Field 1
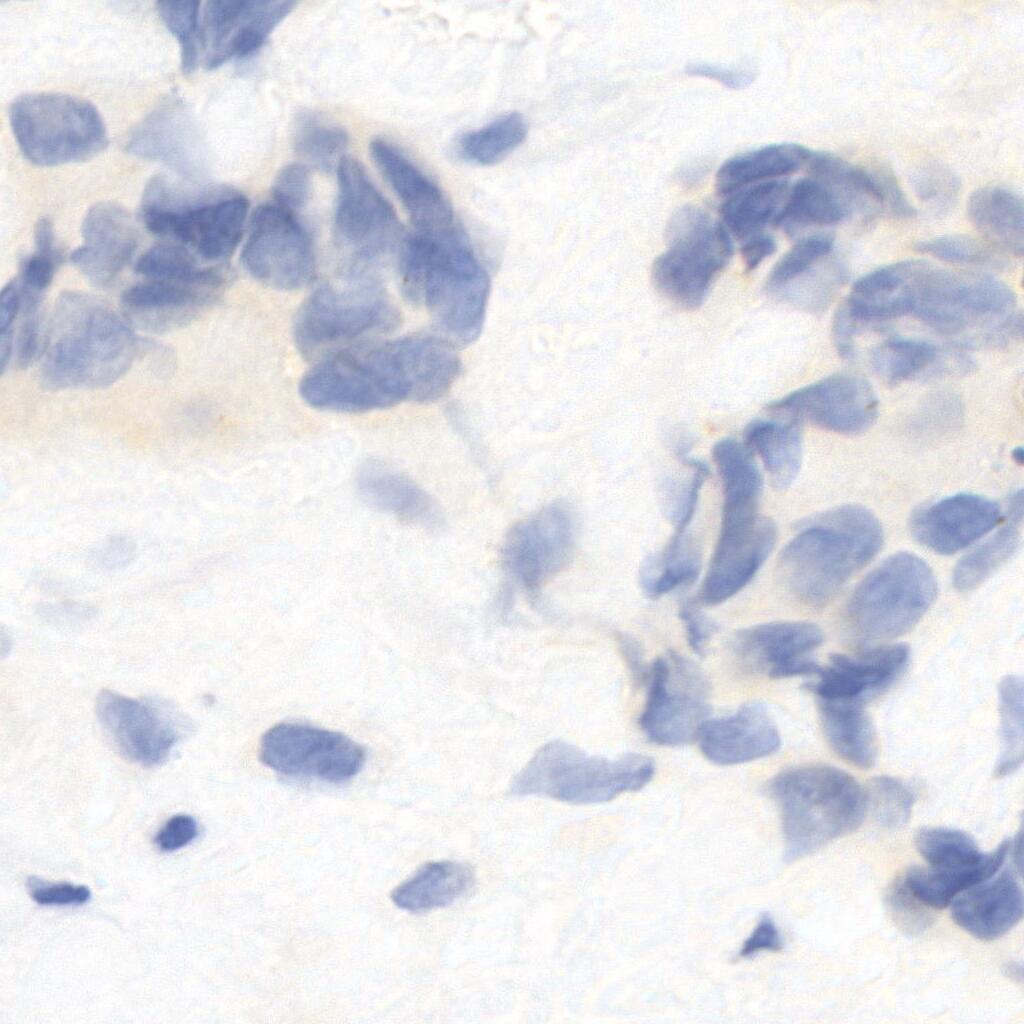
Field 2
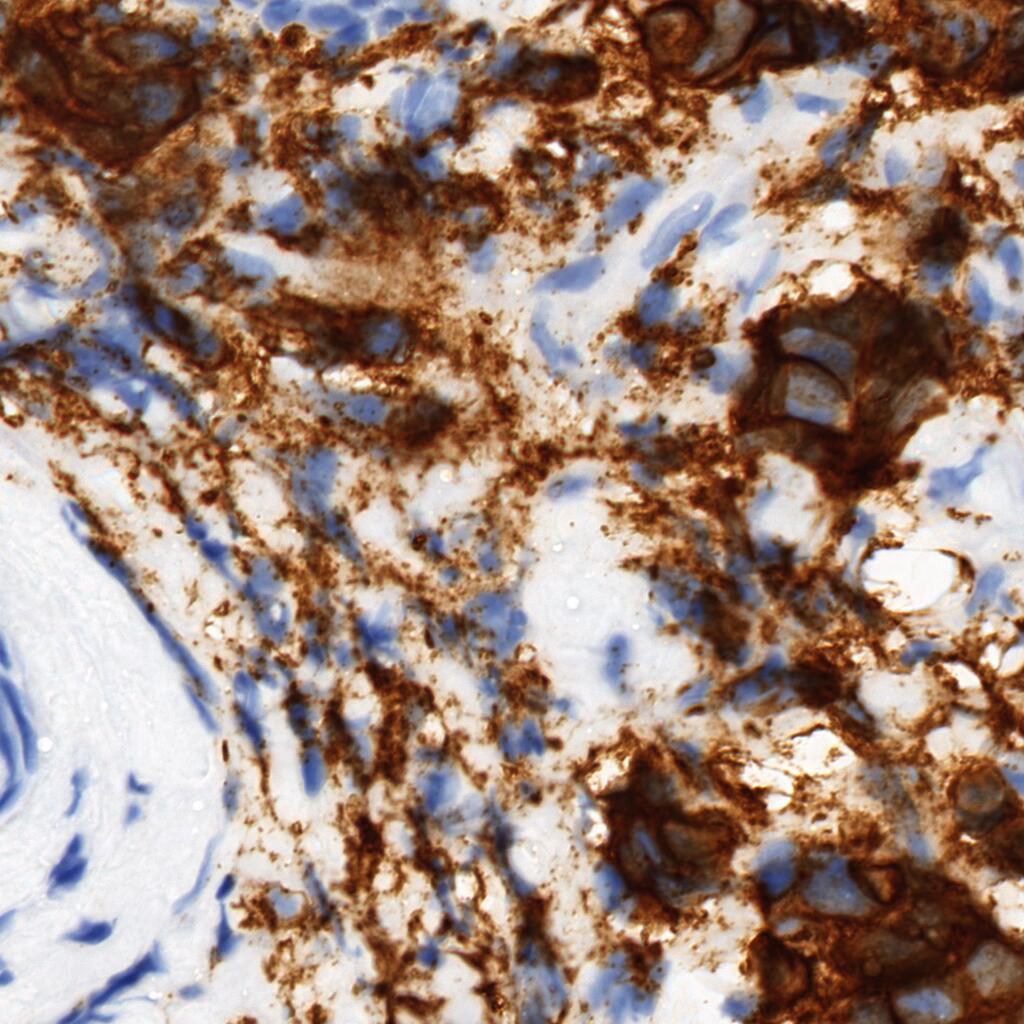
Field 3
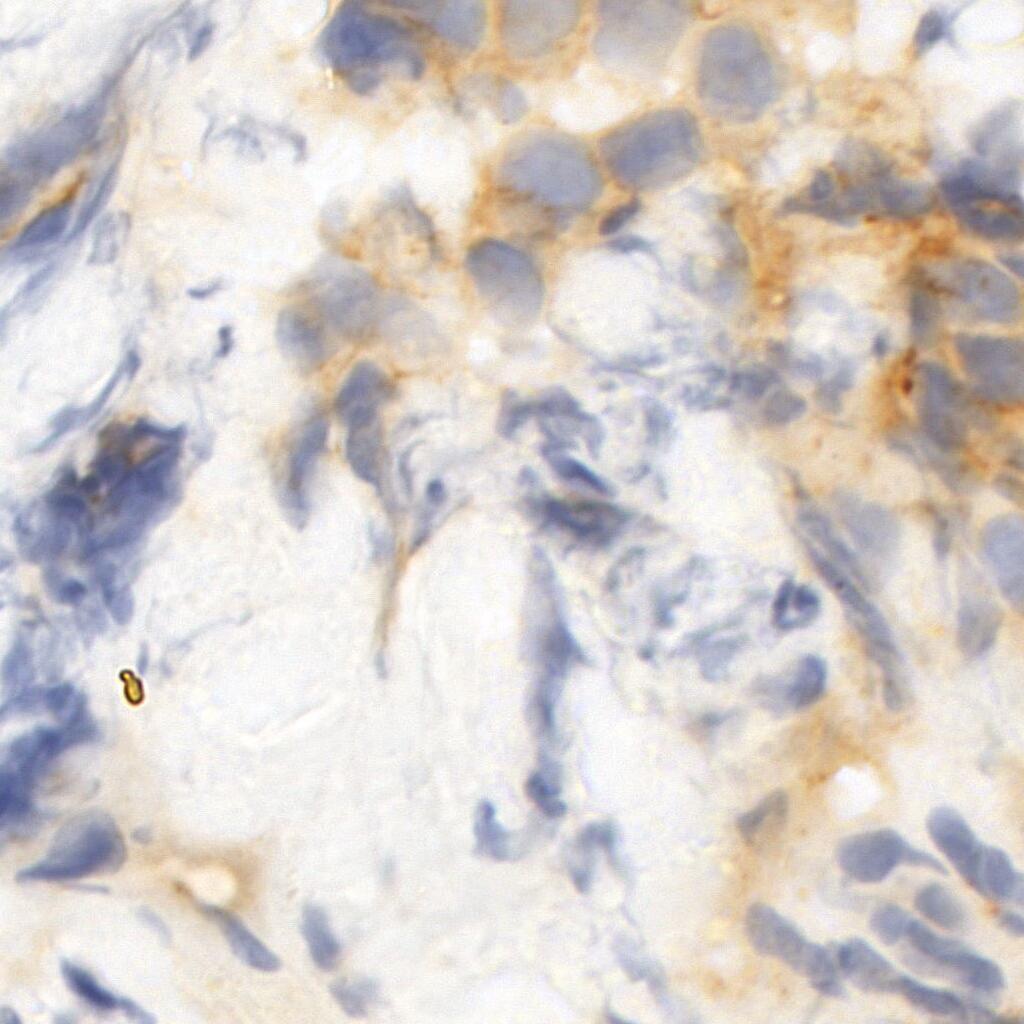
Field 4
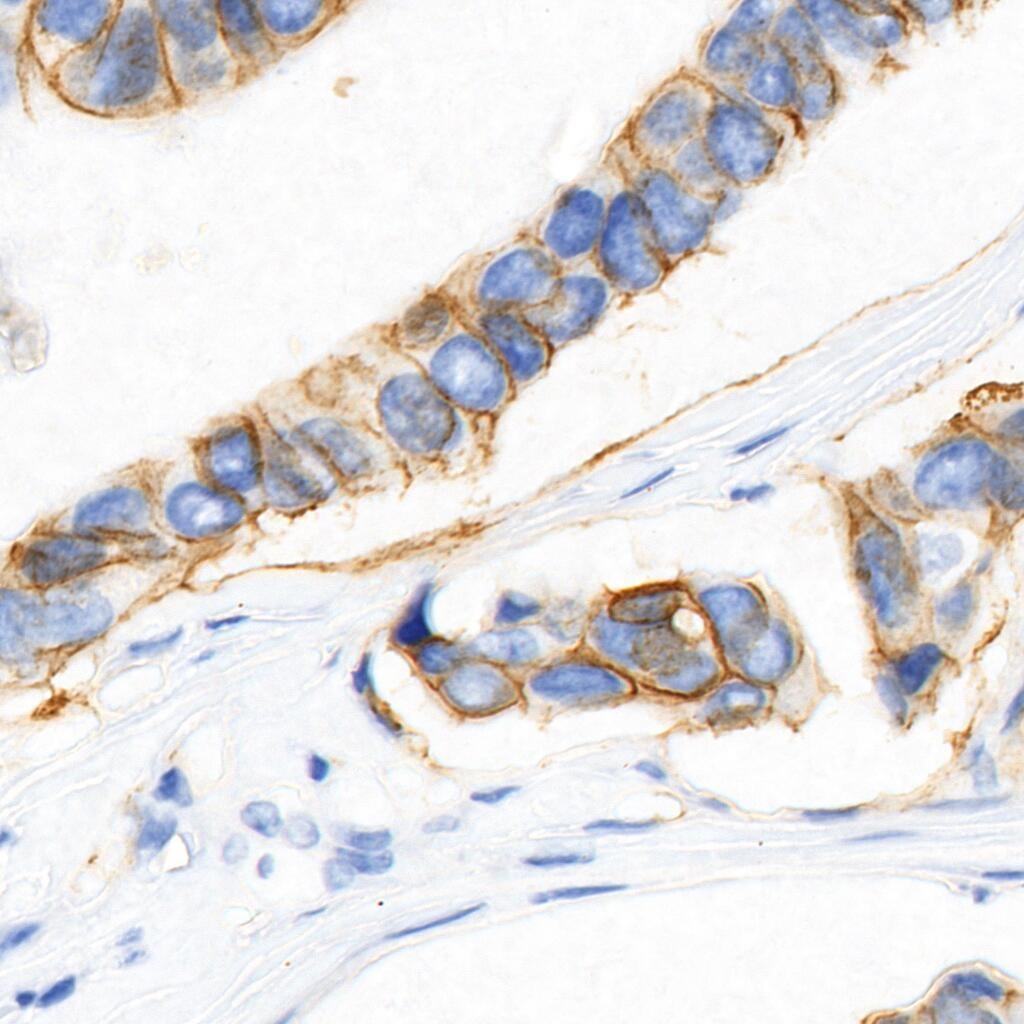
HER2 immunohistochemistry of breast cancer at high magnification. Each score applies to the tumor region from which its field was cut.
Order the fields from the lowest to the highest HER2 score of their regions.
Field 1 (0), Field 3 (1+), Field 4 (2+), Field 2 (3+).
Field 1: negative.
Field 2: positive.
Field 3: negative.
Field 4: equivocal.